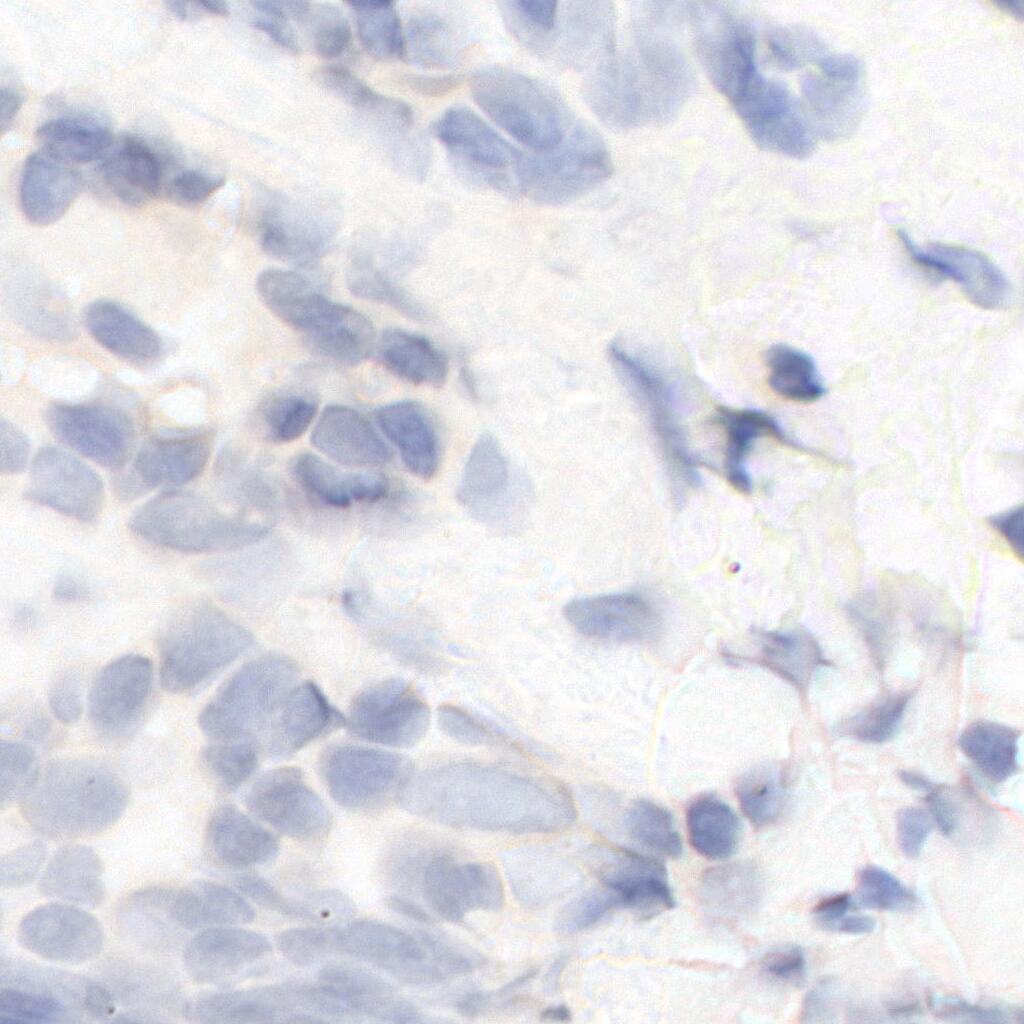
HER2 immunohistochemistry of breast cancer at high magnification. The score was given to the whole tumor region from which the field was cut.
IHC score of the tumor region: 0
Interpretation: negative